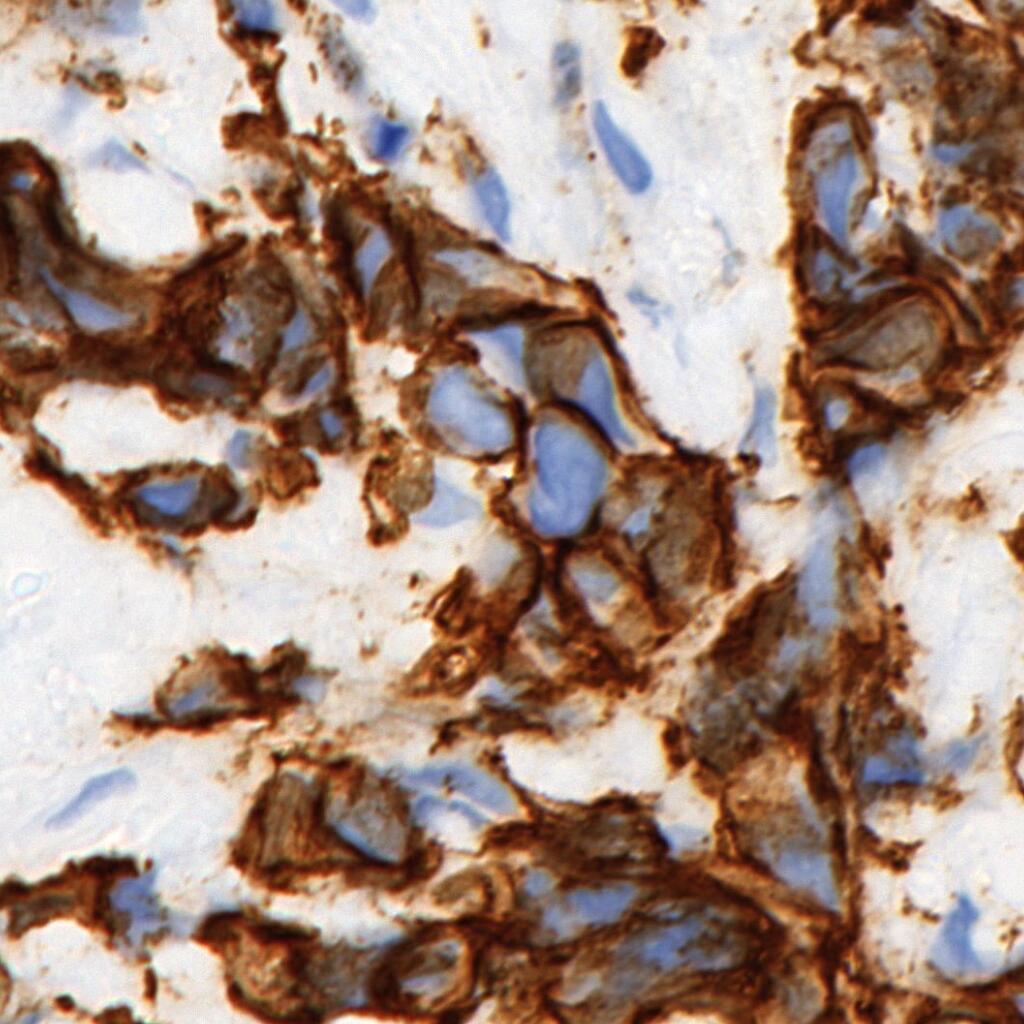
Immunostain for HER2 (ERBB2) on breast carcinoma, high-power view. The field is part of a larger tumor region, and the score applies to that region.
HER2 score of the region: 3+
Interpretation: positive